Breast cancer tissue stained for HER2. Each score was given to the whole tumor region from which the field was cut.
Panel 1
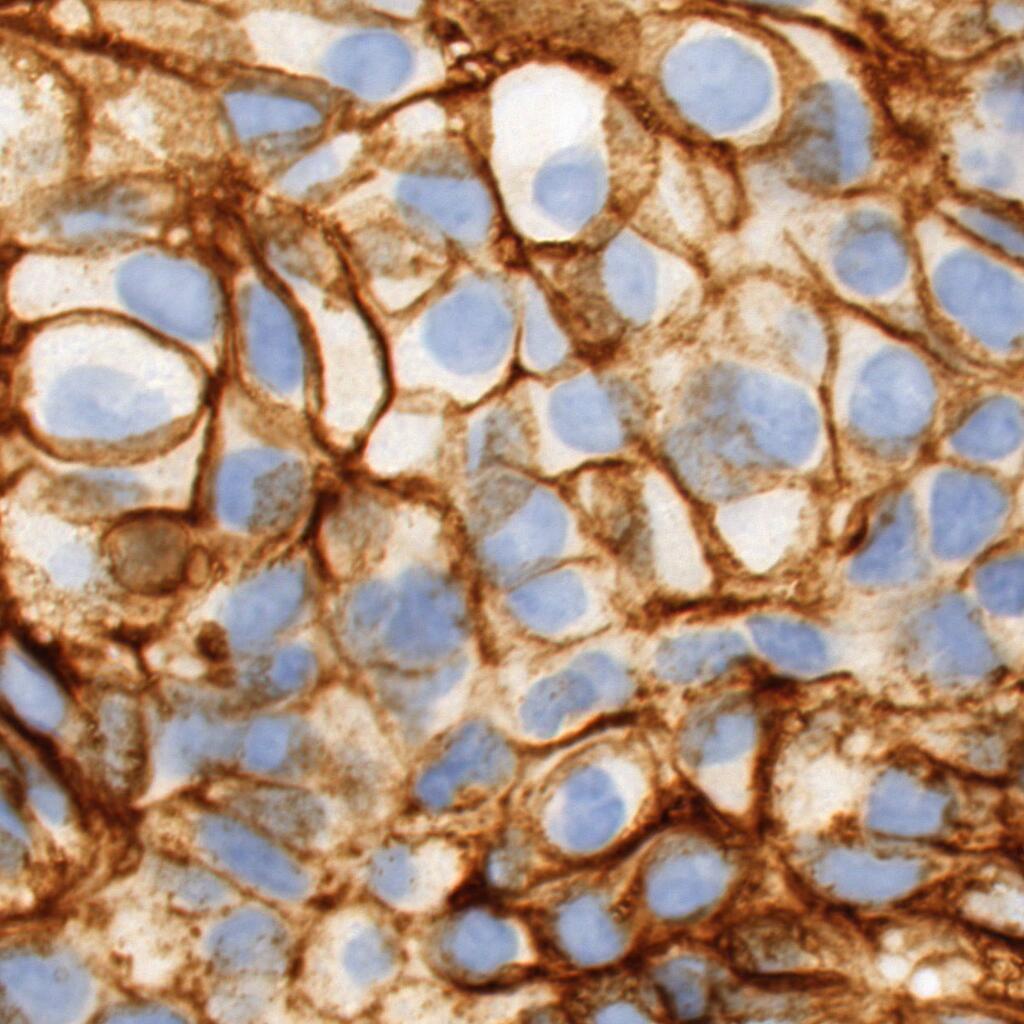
The region scores 3+, a score defined as intense, complete circumferential membrane staining in over 10% of tumor cells. The result is positive.
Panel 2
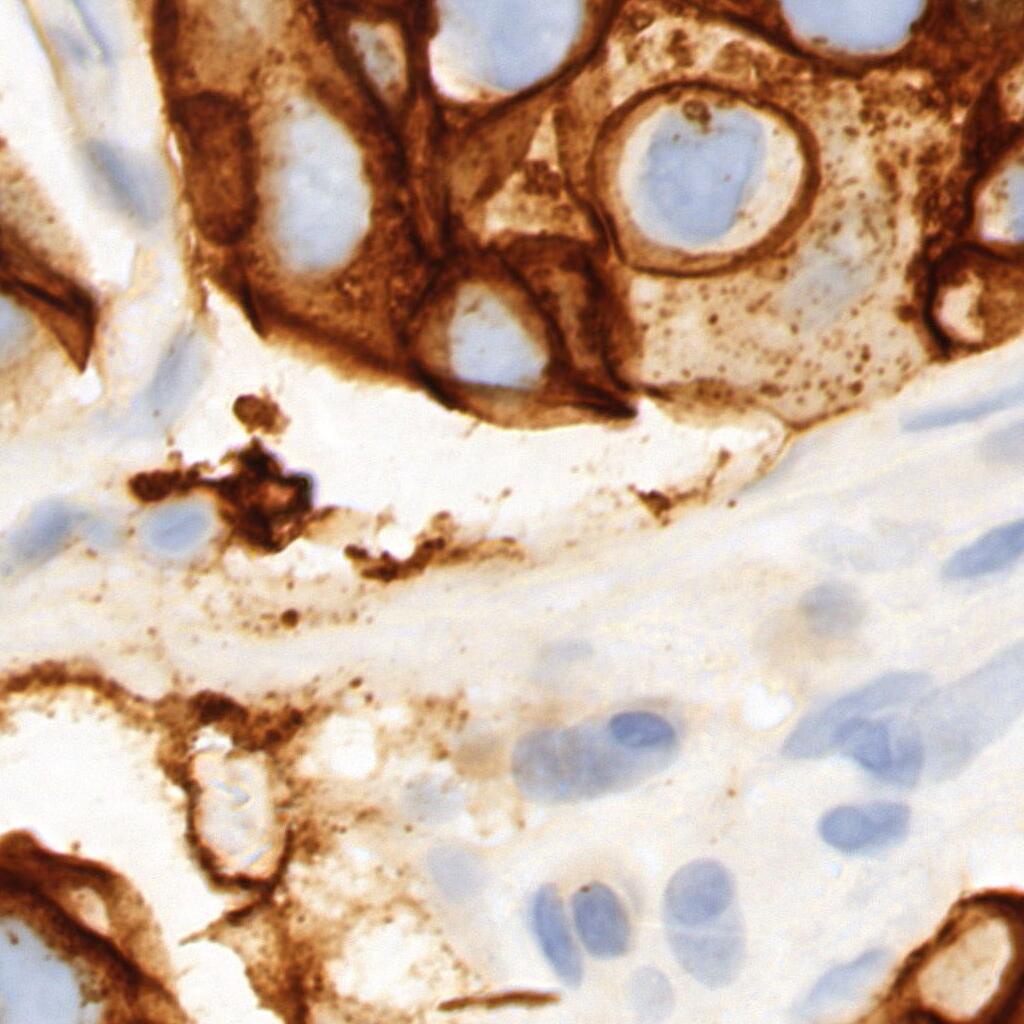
IHC score of the tumor region: 3+, positive. This score means intense, complete circumferential membrane staining in over 10% of tumor cells.